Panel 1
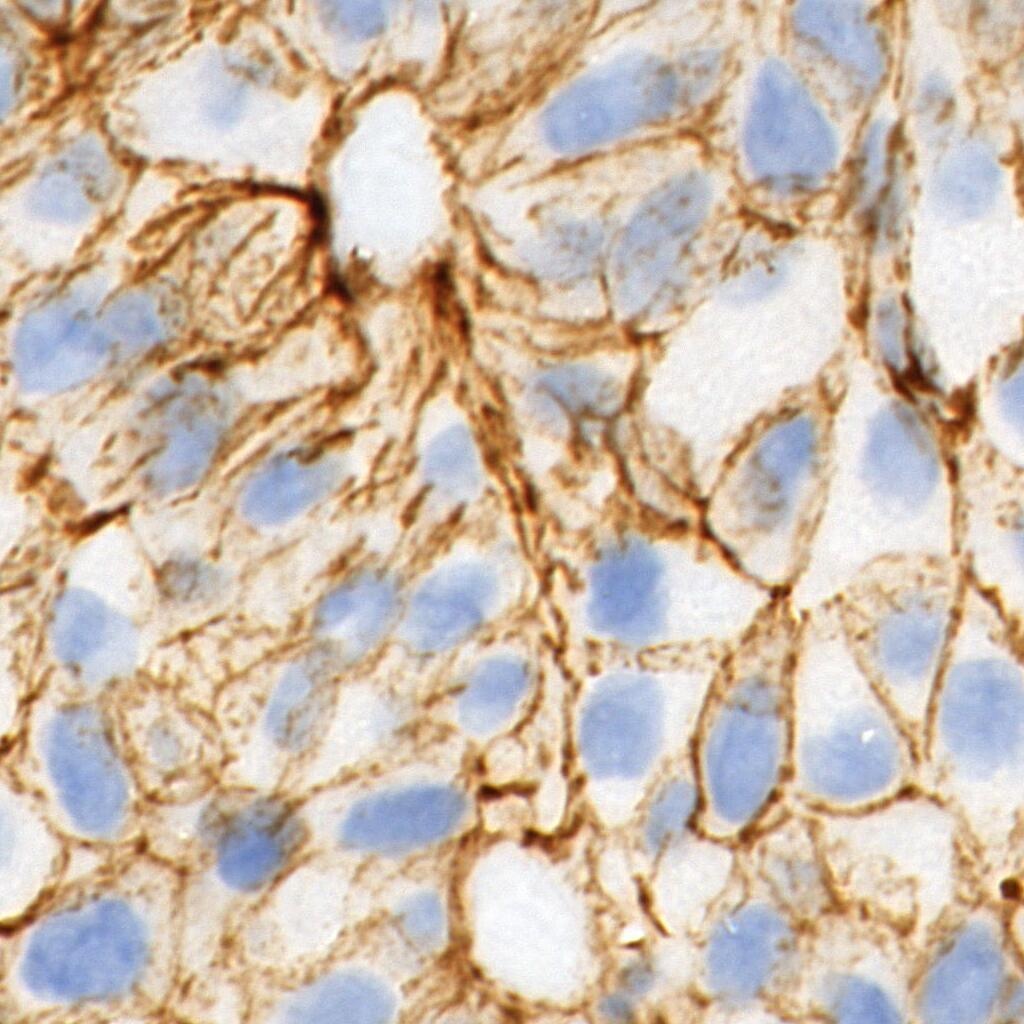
HER2 IHC of a breast tumor.
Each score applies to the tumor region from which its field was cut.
IHC score of the tumor region: 2+, equivocal. This score means weak to moderate complete membrane staining in more than 10% of tumor cells.
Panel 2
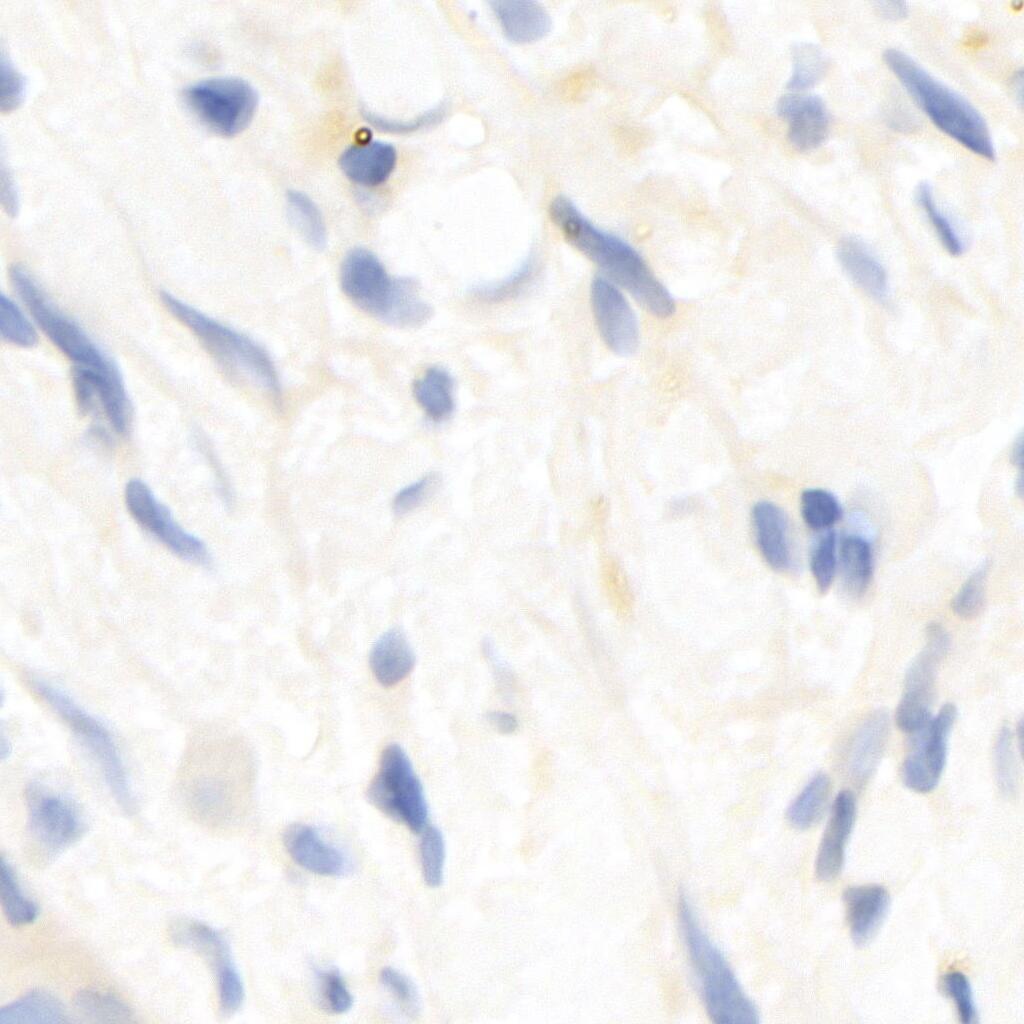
The region is negative for HER2 by immunohistochemistry (score 0).
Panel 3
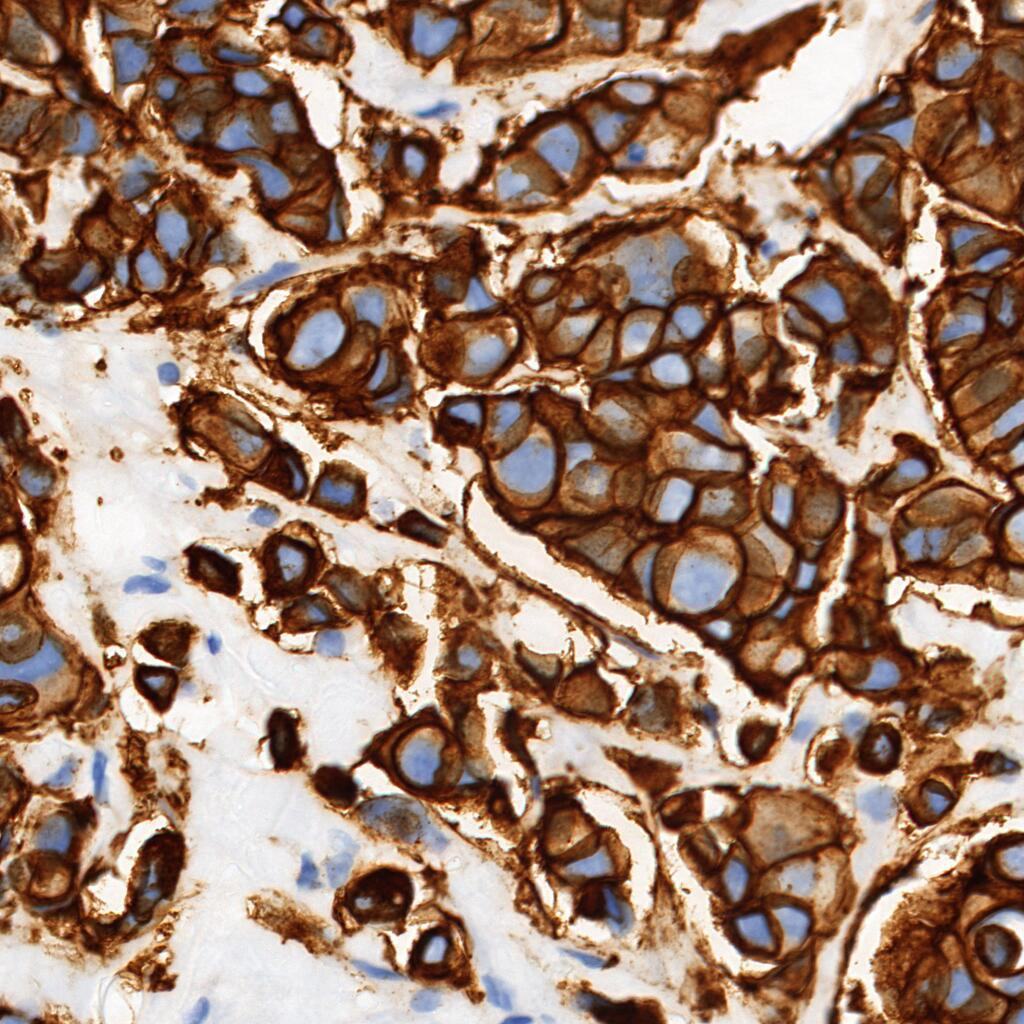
The region is positive for HER2 by immunohistochemistry (score 3+).
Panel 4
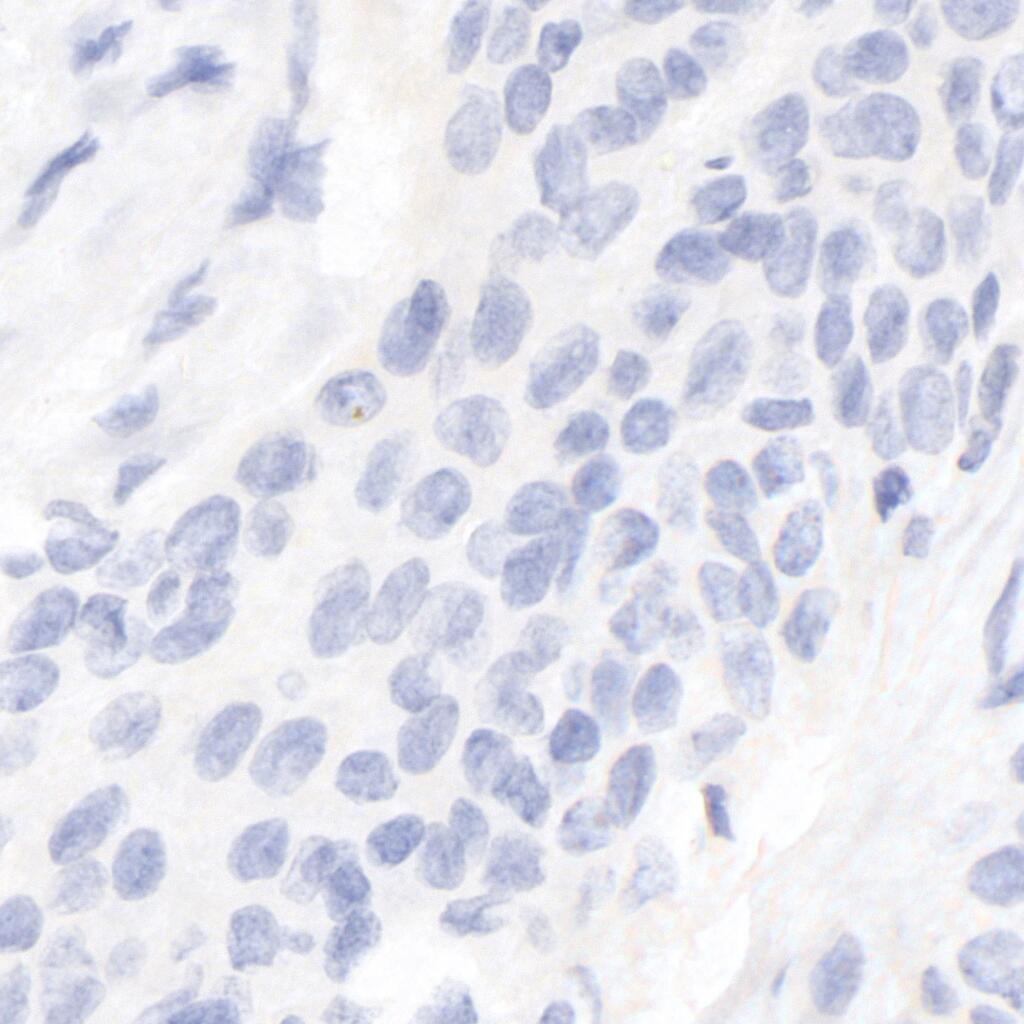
Region's HER2 IHC score: 0 (negative).